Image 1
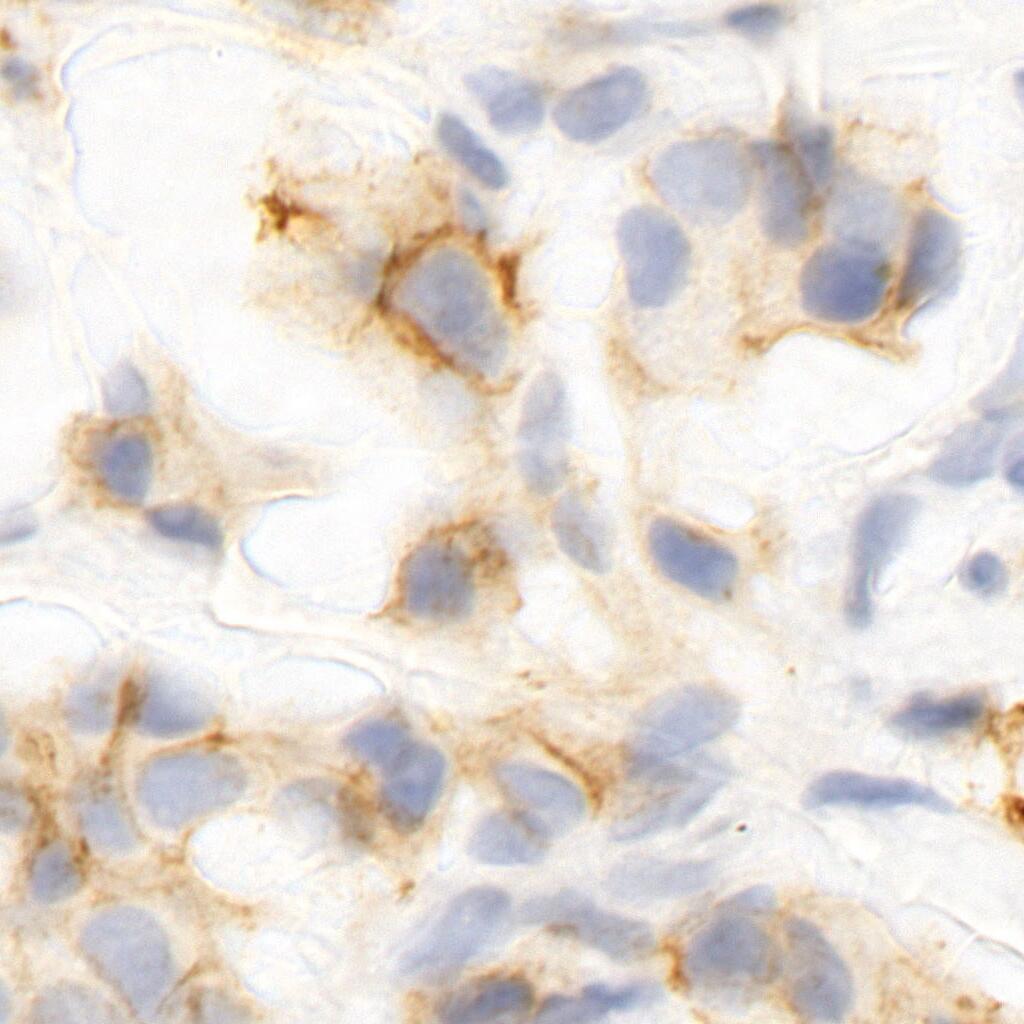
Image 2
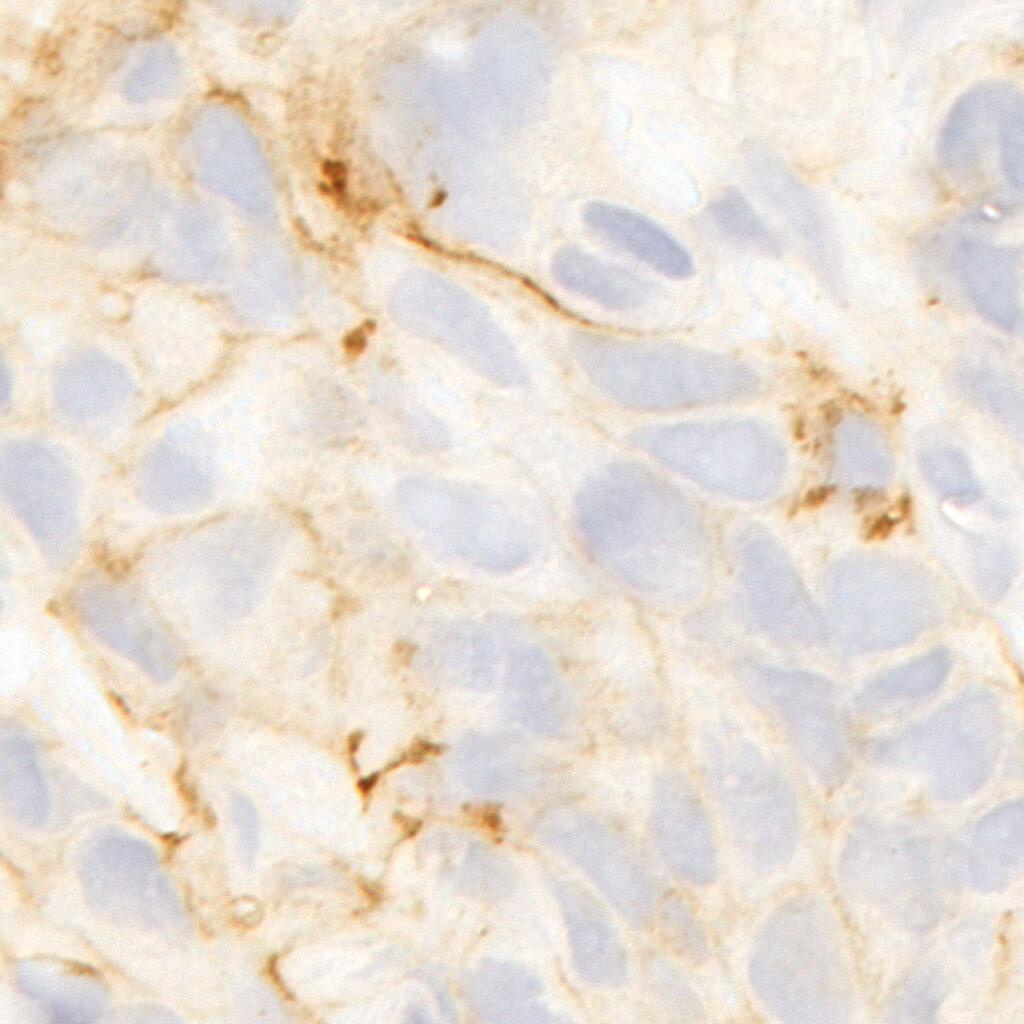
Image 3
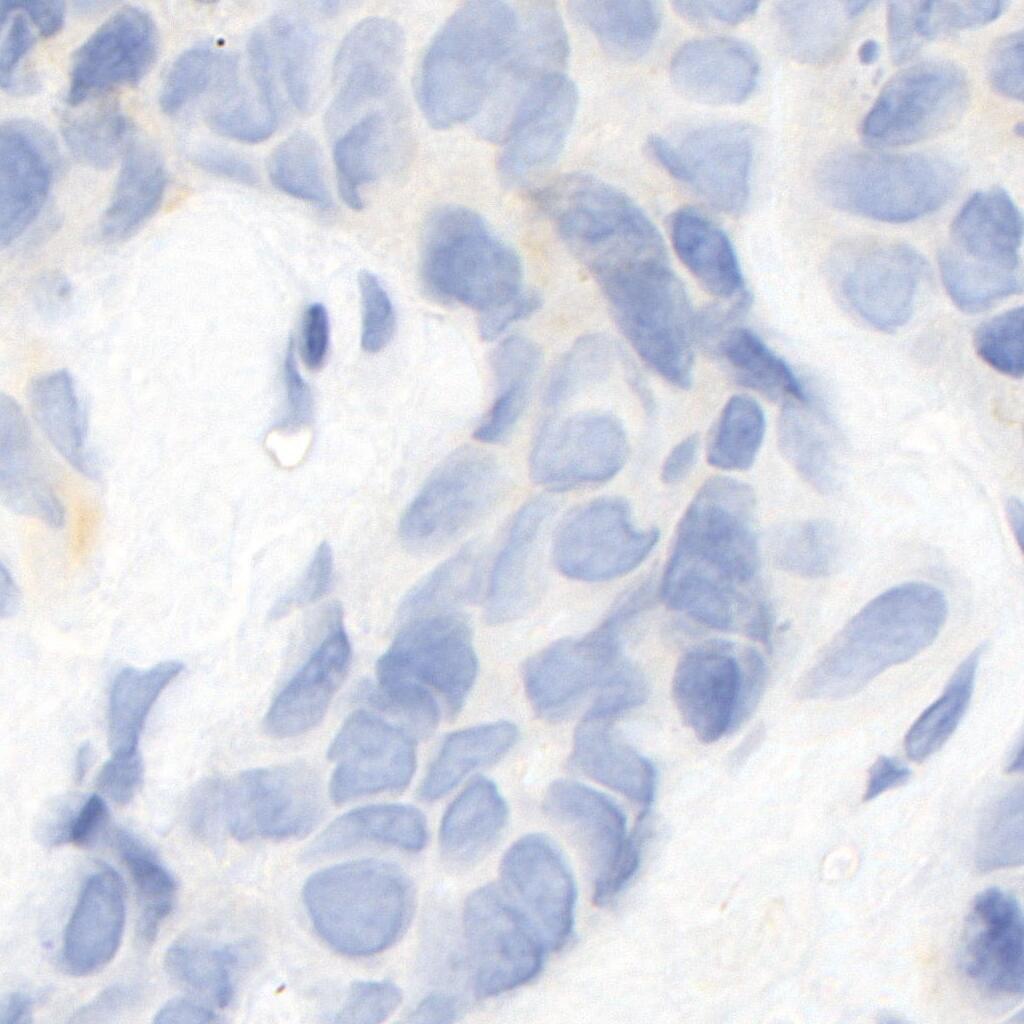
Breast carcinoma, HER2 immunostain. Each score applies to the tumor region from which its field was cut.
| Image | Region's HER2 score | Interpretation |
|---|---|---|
| 1 | 1+ | negative |
| 2 | 1+ | negative |
| 3 | 0 | negative |